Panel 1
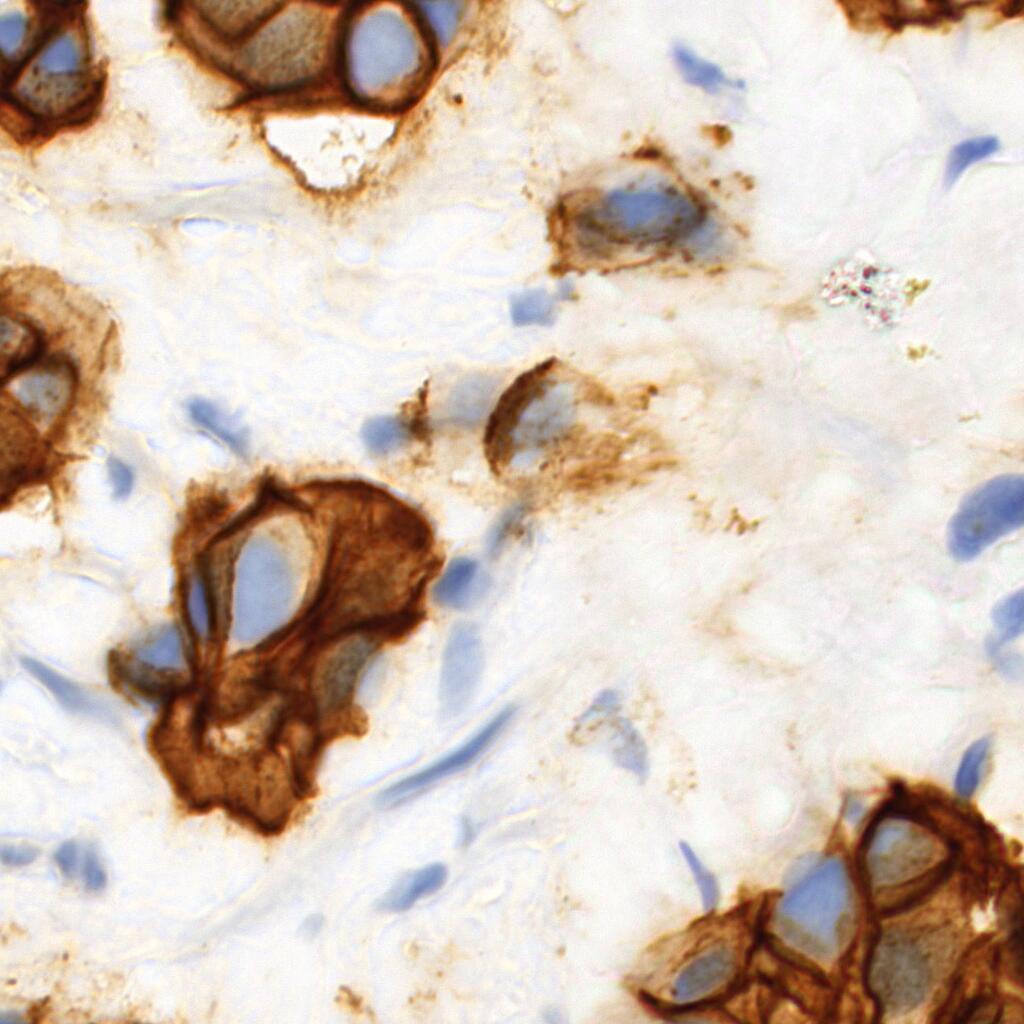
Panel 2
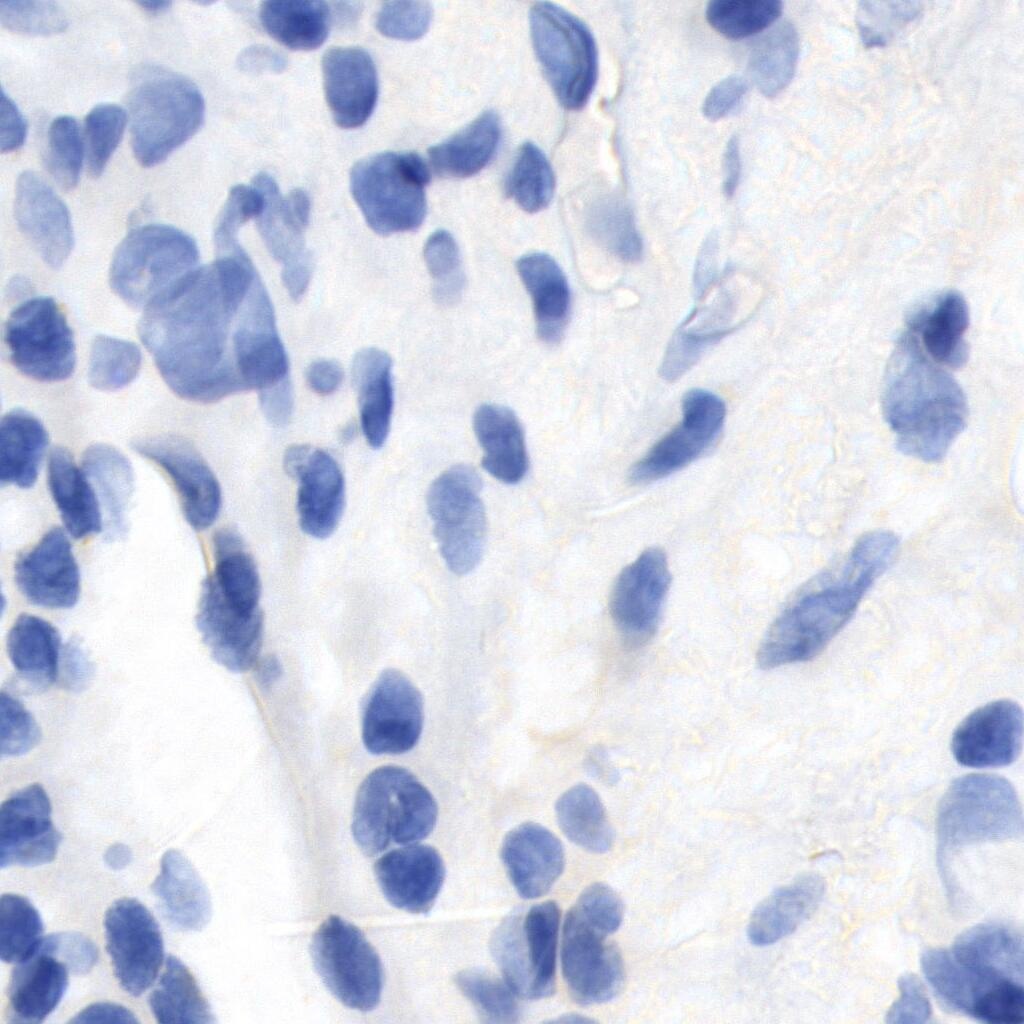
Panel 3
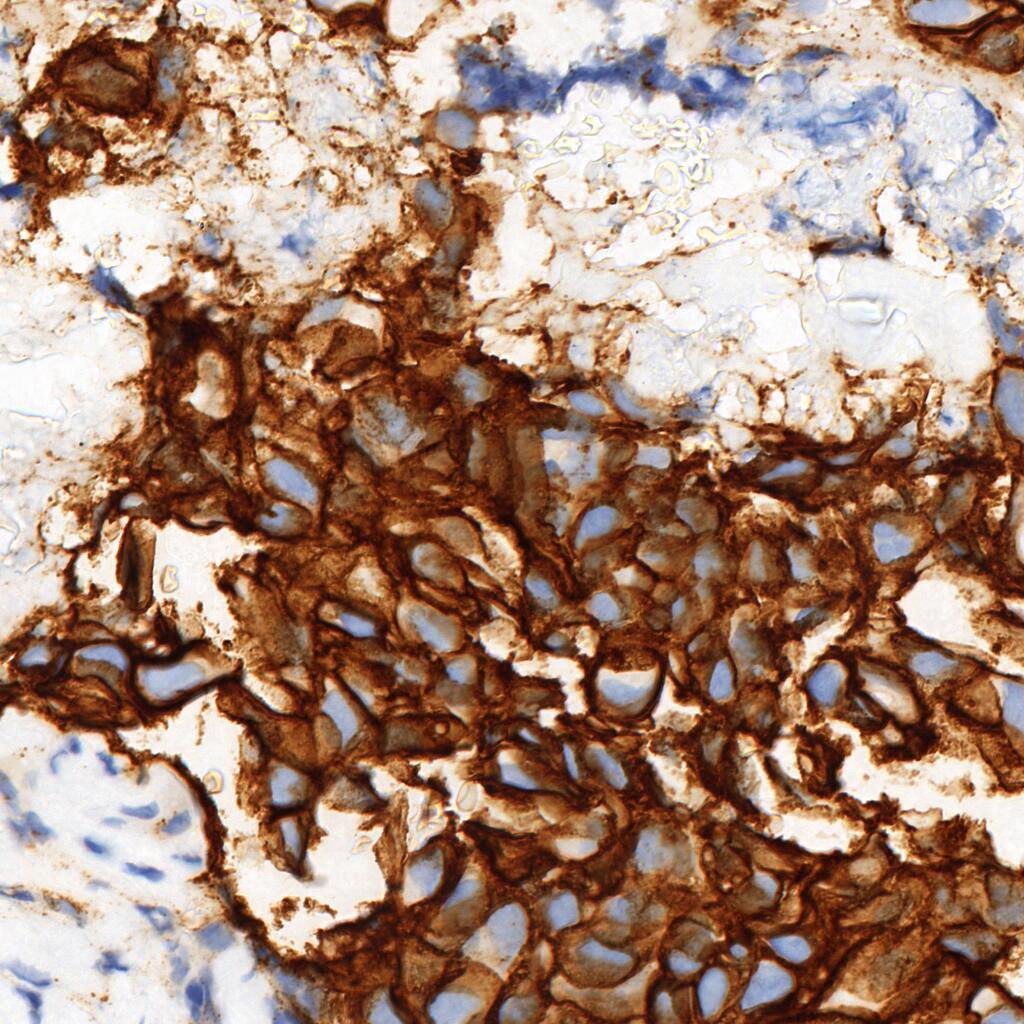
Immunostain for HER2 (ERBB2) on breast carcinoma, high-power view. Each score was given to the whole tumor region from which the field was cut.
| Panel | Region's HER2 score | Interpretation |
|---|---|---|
| 1 | 3+ | positive |
| 2 | 0 | negative |
| 3 | 3+ | positive |